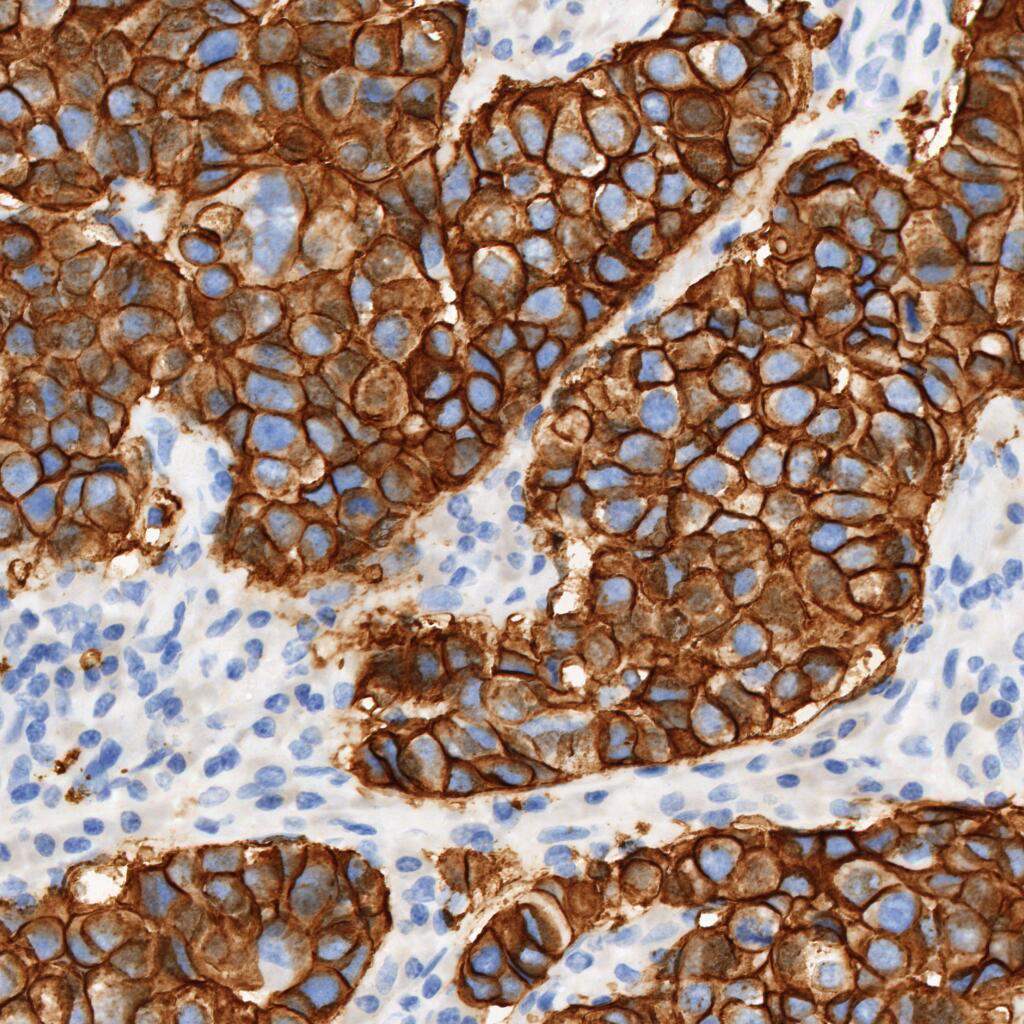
Immunostain for HER2 (ERBB2) on breast carcinoma, high-power view.
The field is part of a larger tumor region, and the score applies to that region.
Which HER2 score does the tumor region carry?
The region scores 3+, which is positive.